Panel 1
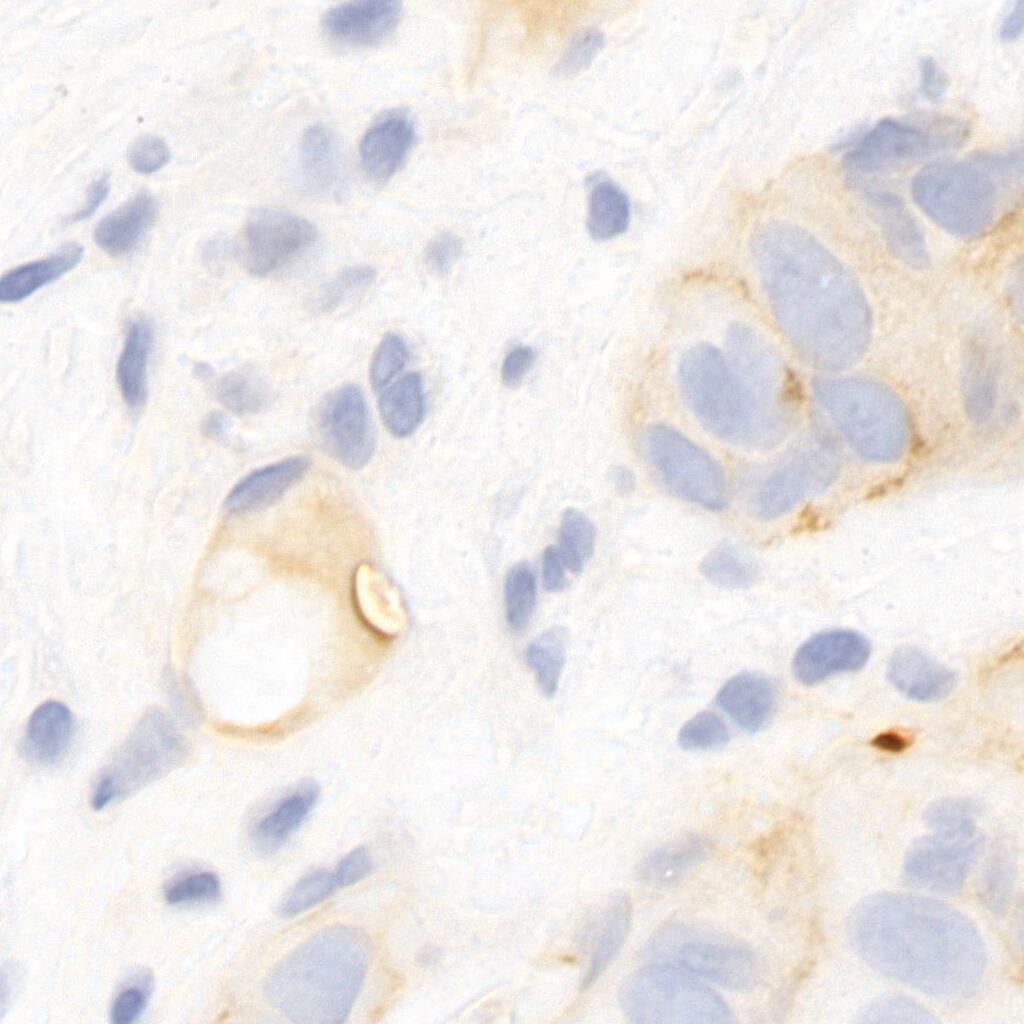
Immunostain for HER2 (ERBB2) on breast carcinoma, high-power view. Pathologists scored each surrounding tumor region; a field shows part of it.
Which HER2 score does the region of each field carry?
The region scores 1+, a score defined as faint or weak, incomplete membrane staining. The result is negative.
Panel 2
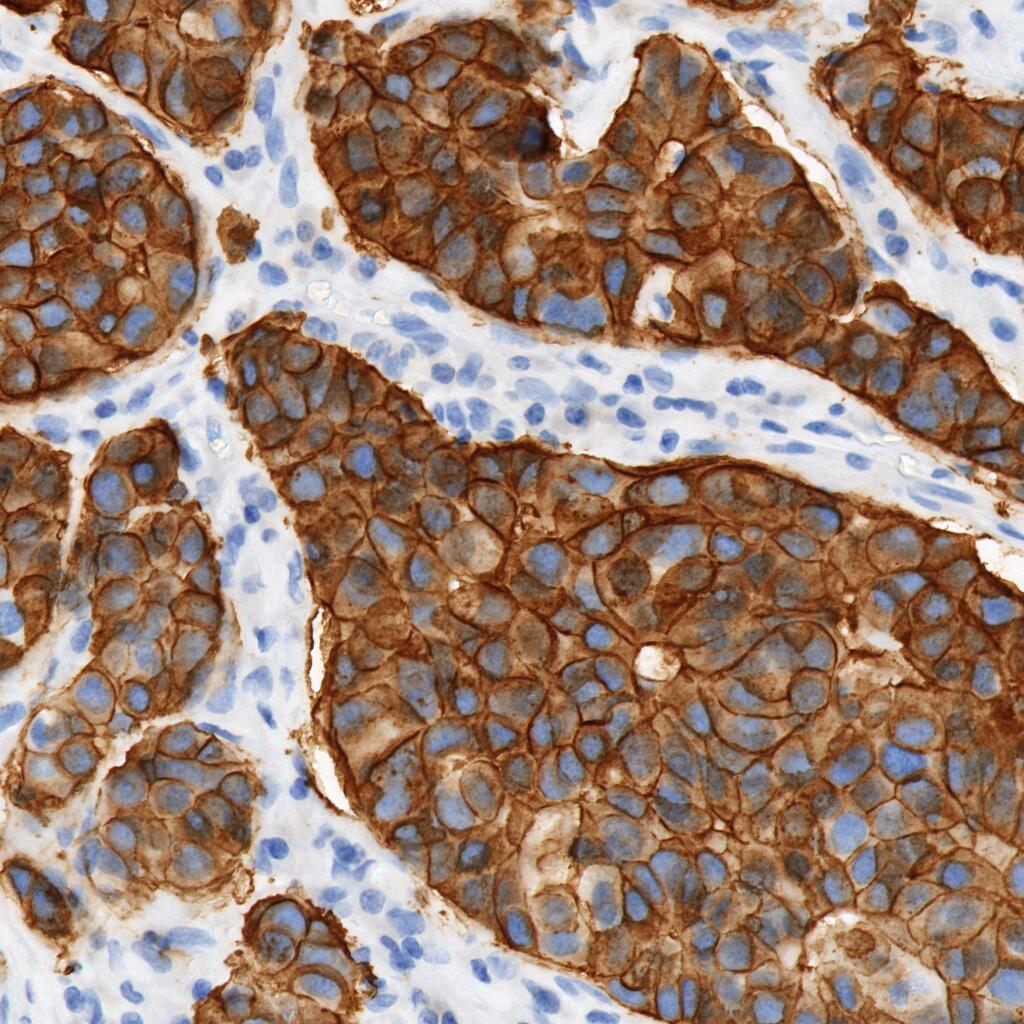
The region scores 3+, a score defined as strong, complete circumferential membrane staining in more than 10% of tumor cells. The result is positive.